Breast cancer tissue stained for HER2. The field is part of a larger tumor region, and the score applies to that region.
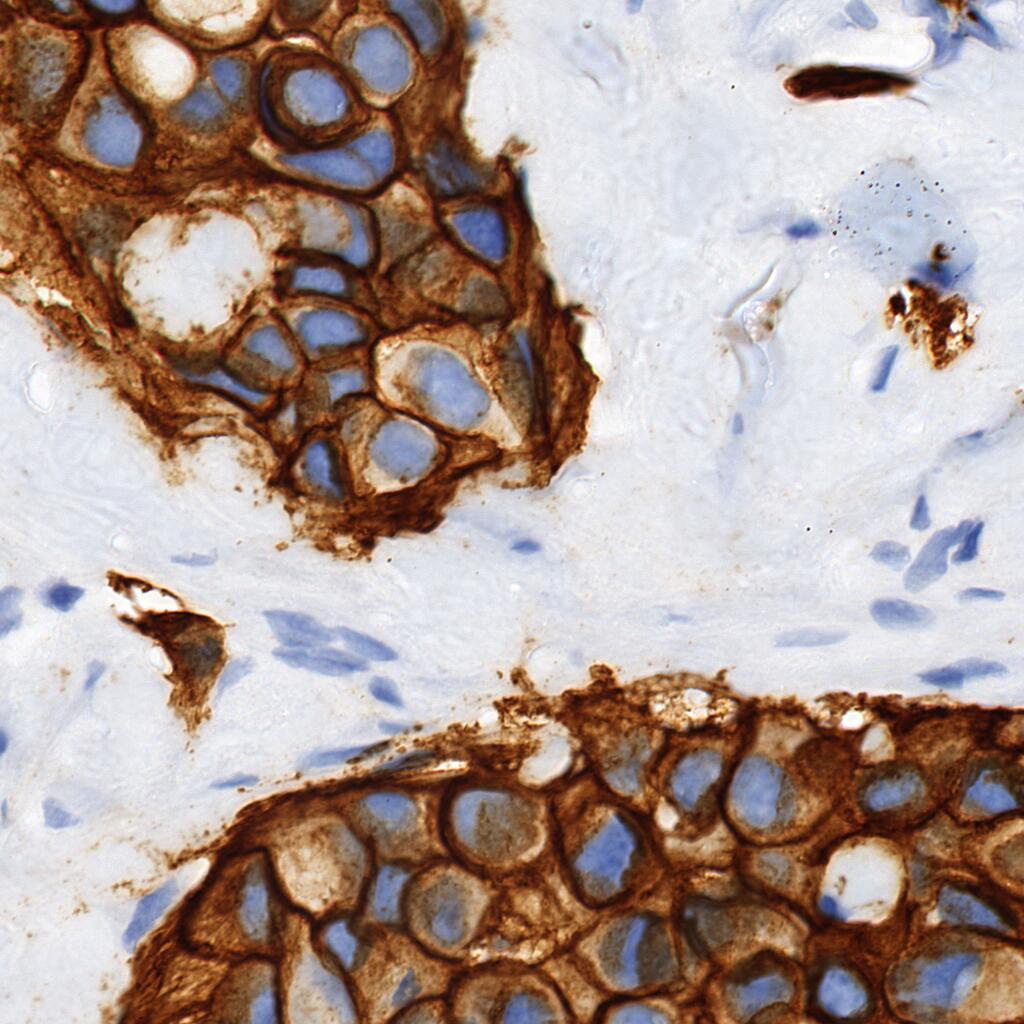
Region's HER2 IHC score: 3+
Interpretation: positive